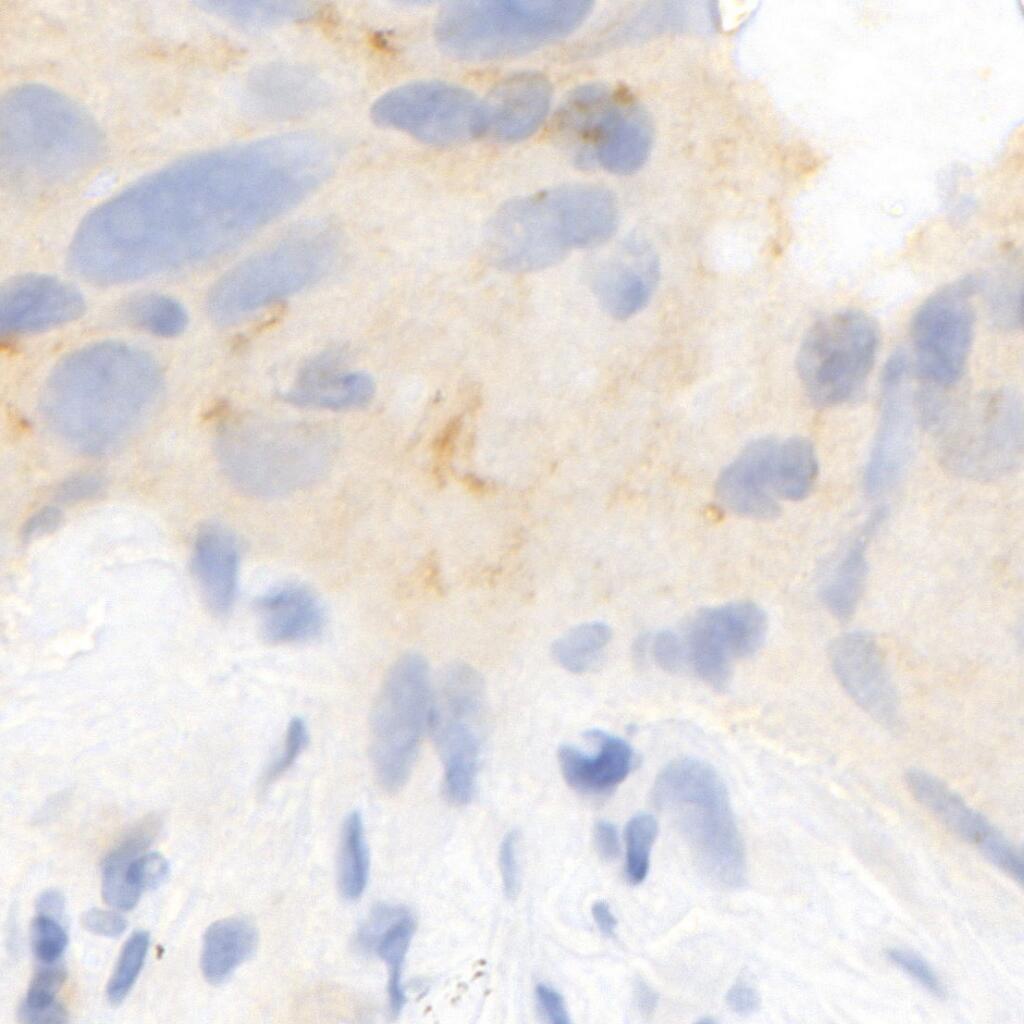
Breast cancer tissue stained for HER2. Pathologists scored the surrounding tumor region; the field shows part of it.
The region is negative for HER2 by immunohistochemistry (score 0).